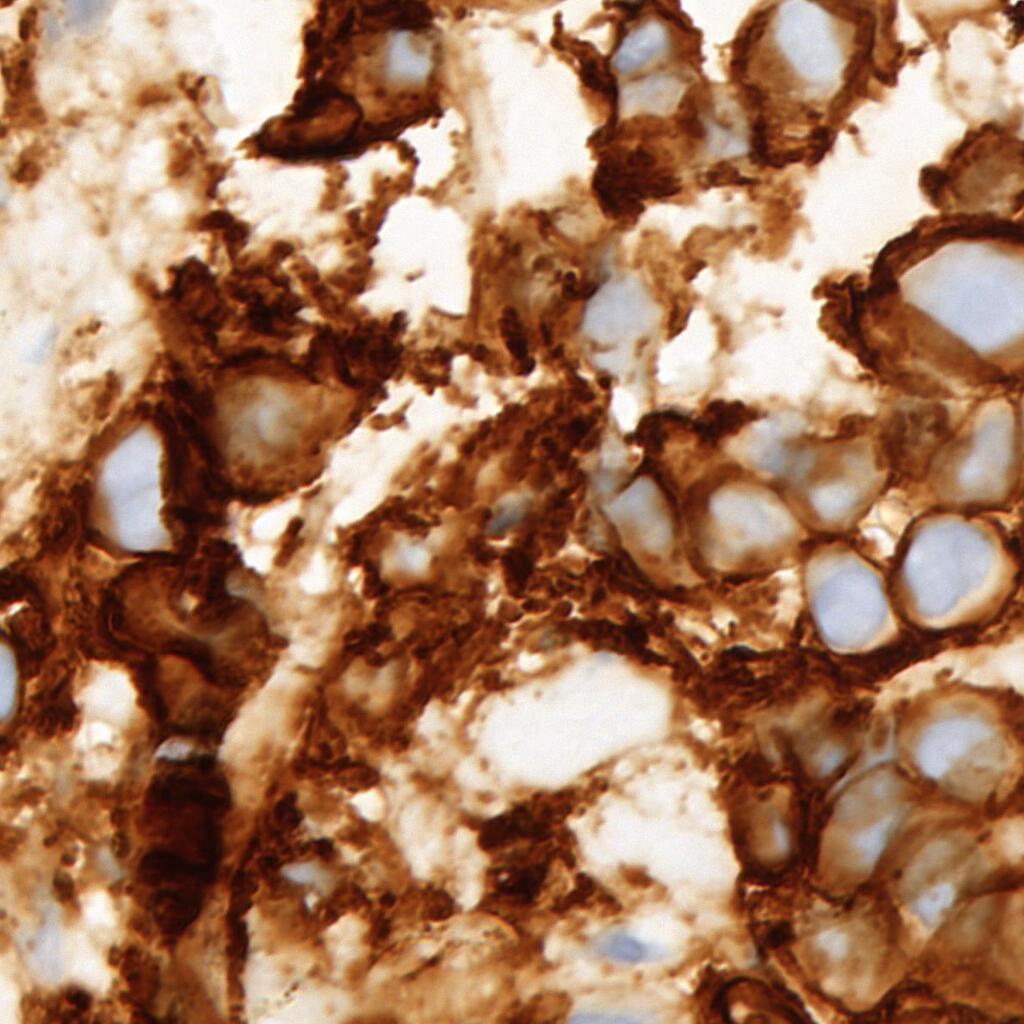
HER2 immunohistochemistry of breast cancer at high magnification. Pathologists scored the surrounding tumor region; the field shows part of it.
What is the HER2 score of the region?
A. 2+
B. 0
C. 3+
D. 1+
C. 3+